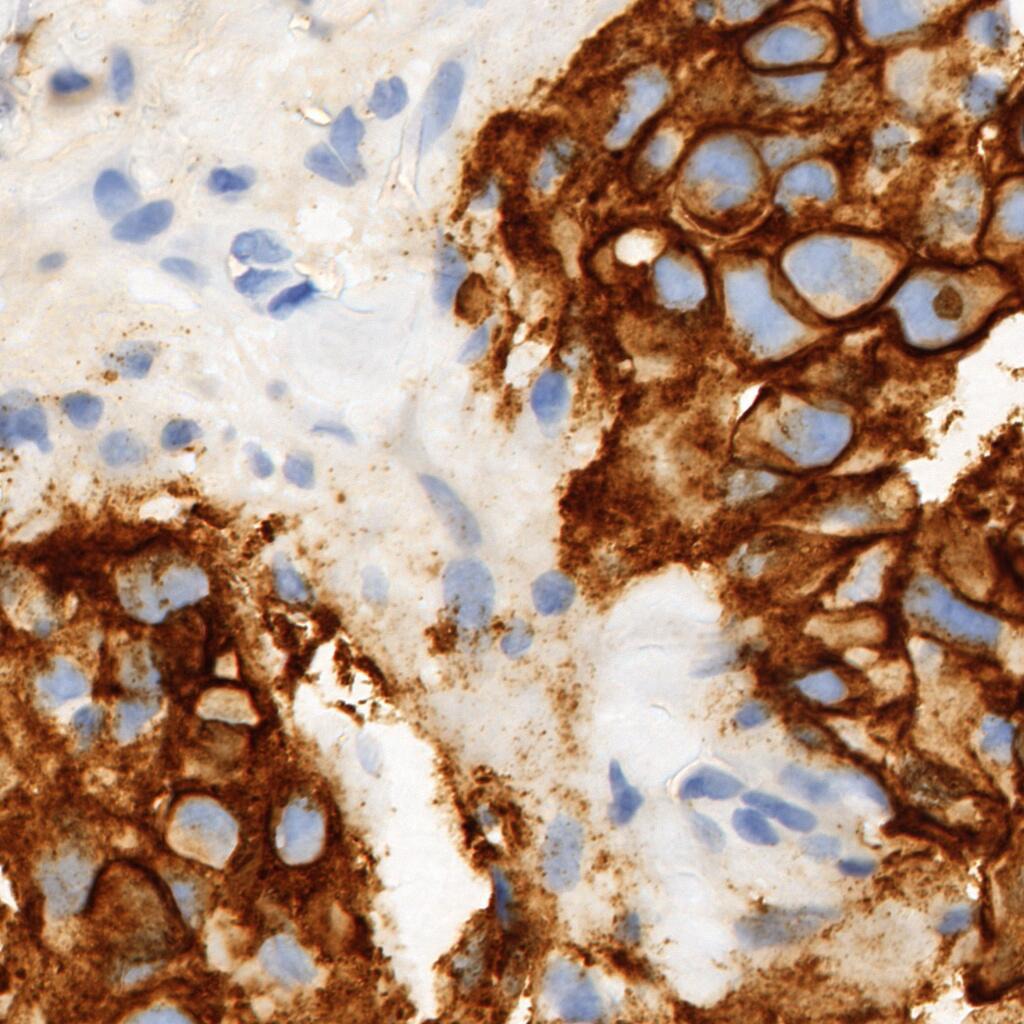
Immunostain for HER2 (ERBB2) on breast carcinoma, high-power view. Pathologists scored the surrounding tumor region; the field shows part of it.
The region scores 3+, a score defined as strong, complete circumferential membrane staining in more than 10% of tumor cells. The result is positive.